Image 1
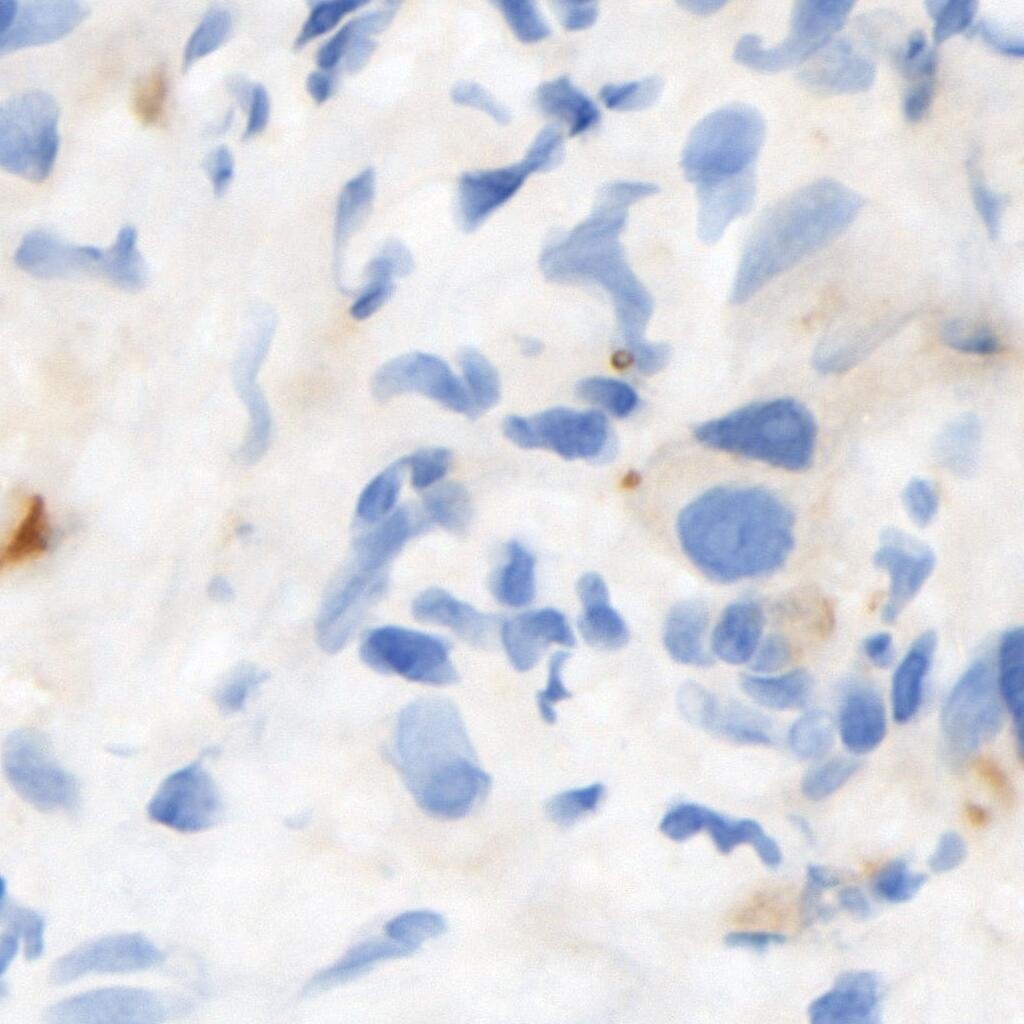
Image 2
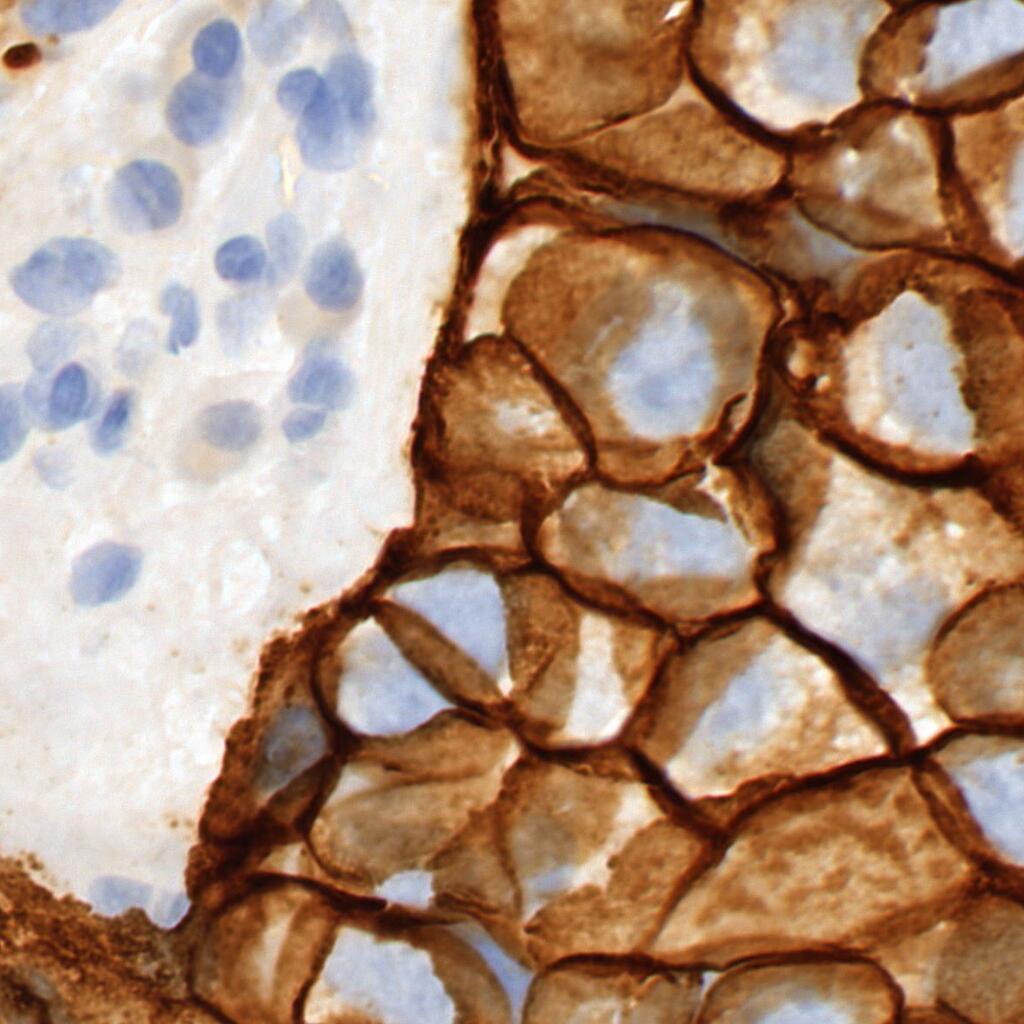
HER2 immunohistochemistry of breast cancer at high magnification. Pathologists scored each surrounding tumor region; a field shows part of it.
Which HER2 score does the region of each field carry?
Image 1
The region scores 0, which is negative. One field does not decide a patient's score, which is read over all tumor cells in the specimen.
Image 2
The region is positive for HER2 by immunohistochemistry (score 3+).